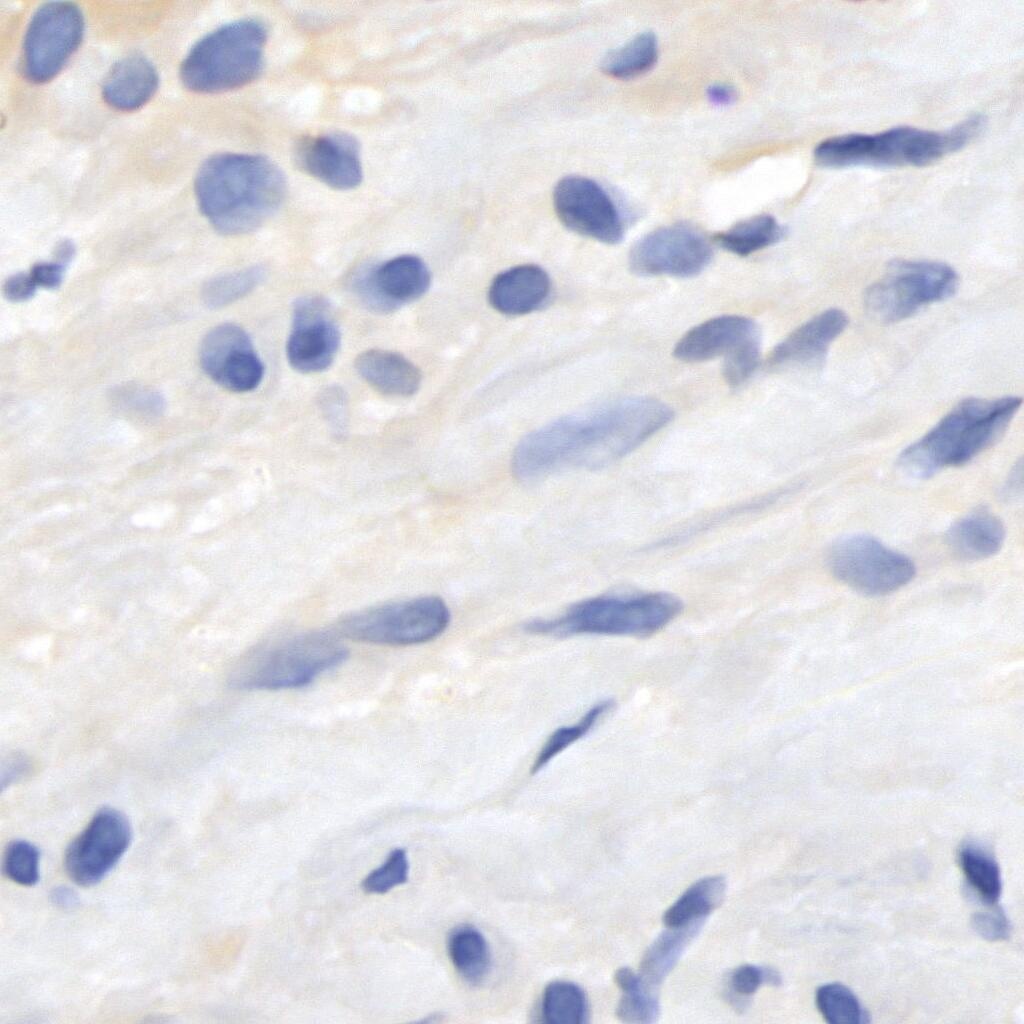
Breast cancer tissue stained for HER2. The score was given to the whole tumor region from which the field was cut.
The region scores 0, which is negative.